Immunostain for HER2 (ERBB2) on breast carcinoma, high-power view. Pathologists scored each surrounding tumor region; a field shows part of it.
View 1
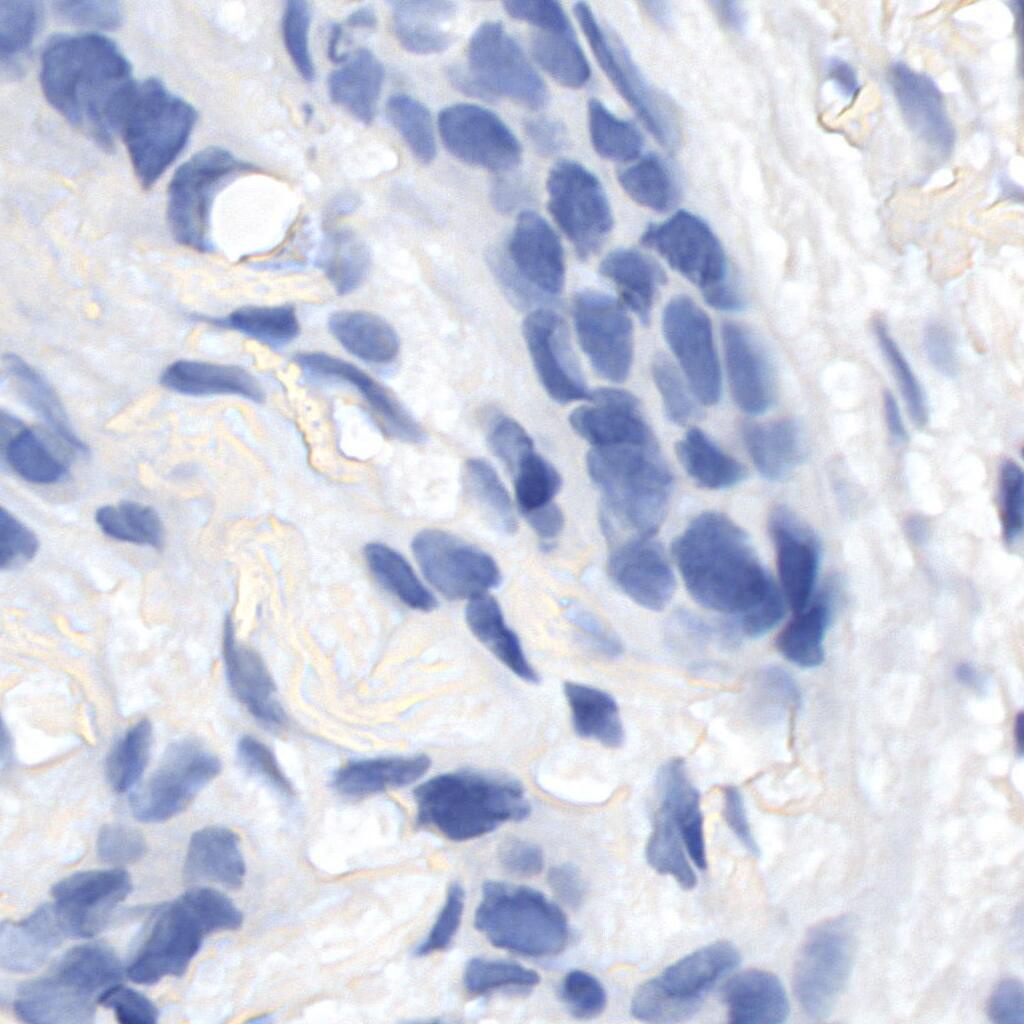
HER2 score of the region: 0
Interpretation: negative
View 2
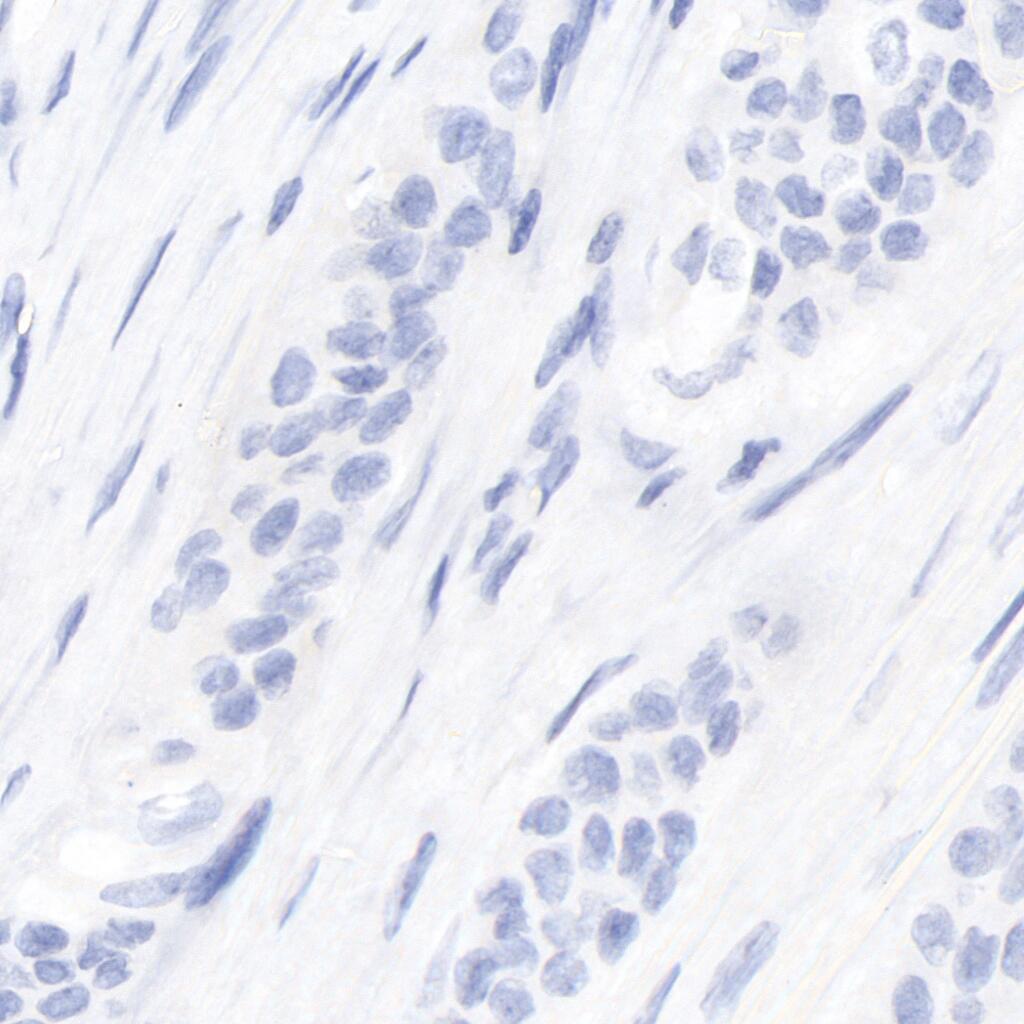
IHC score of the tumor region: 0
Interpretation: negative